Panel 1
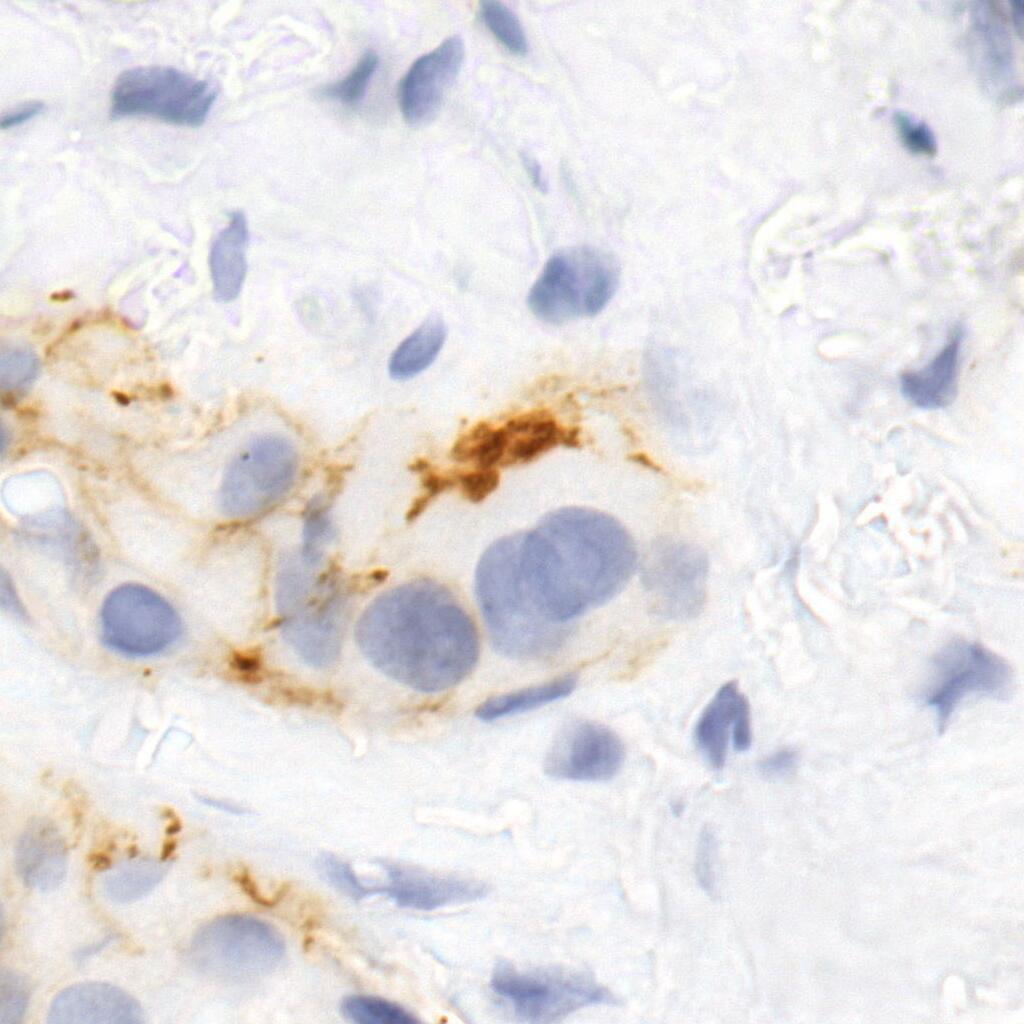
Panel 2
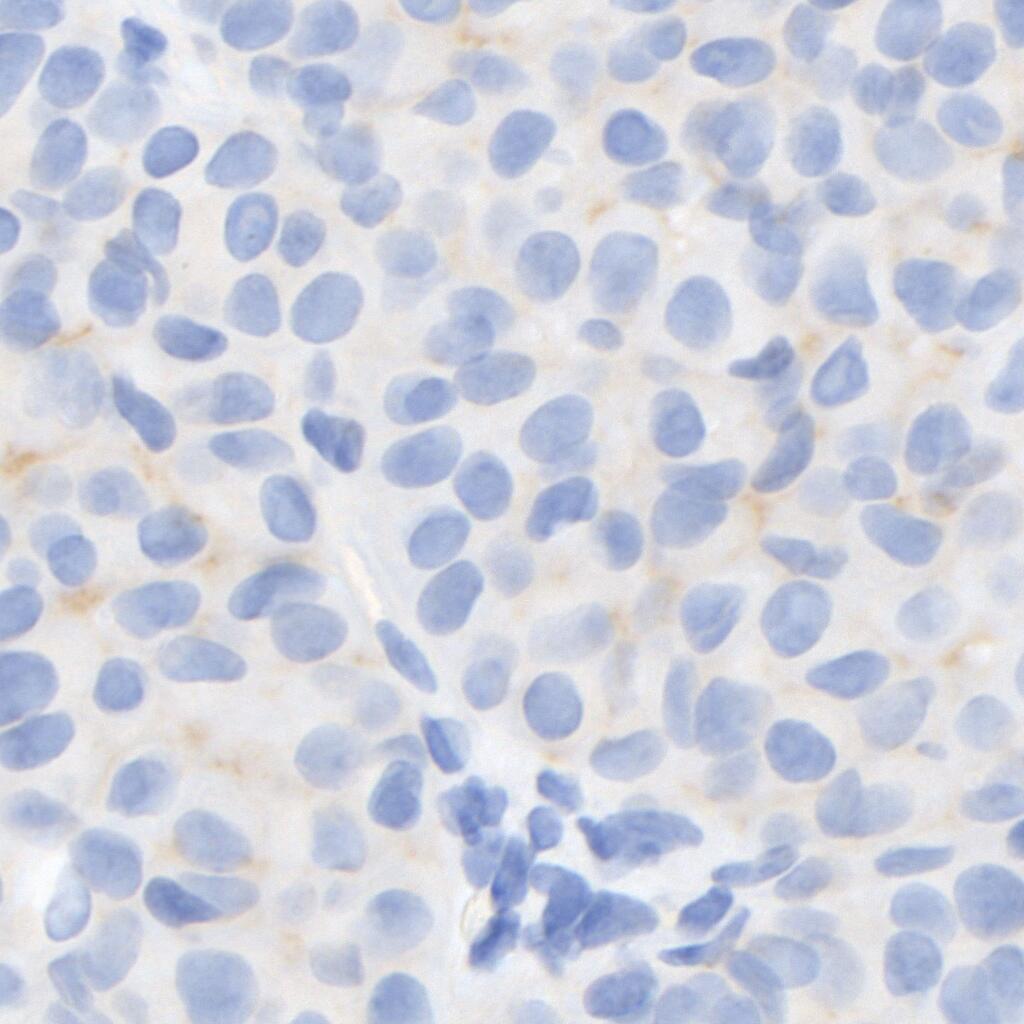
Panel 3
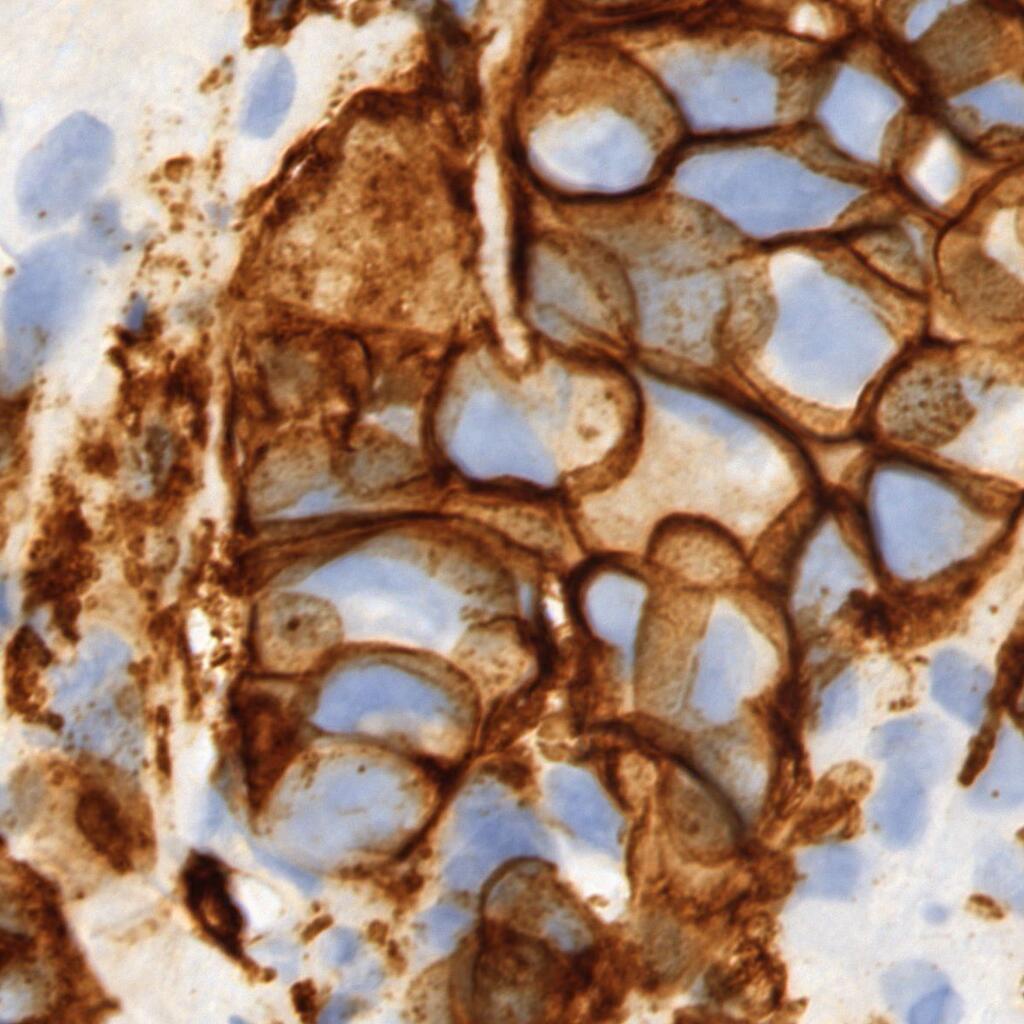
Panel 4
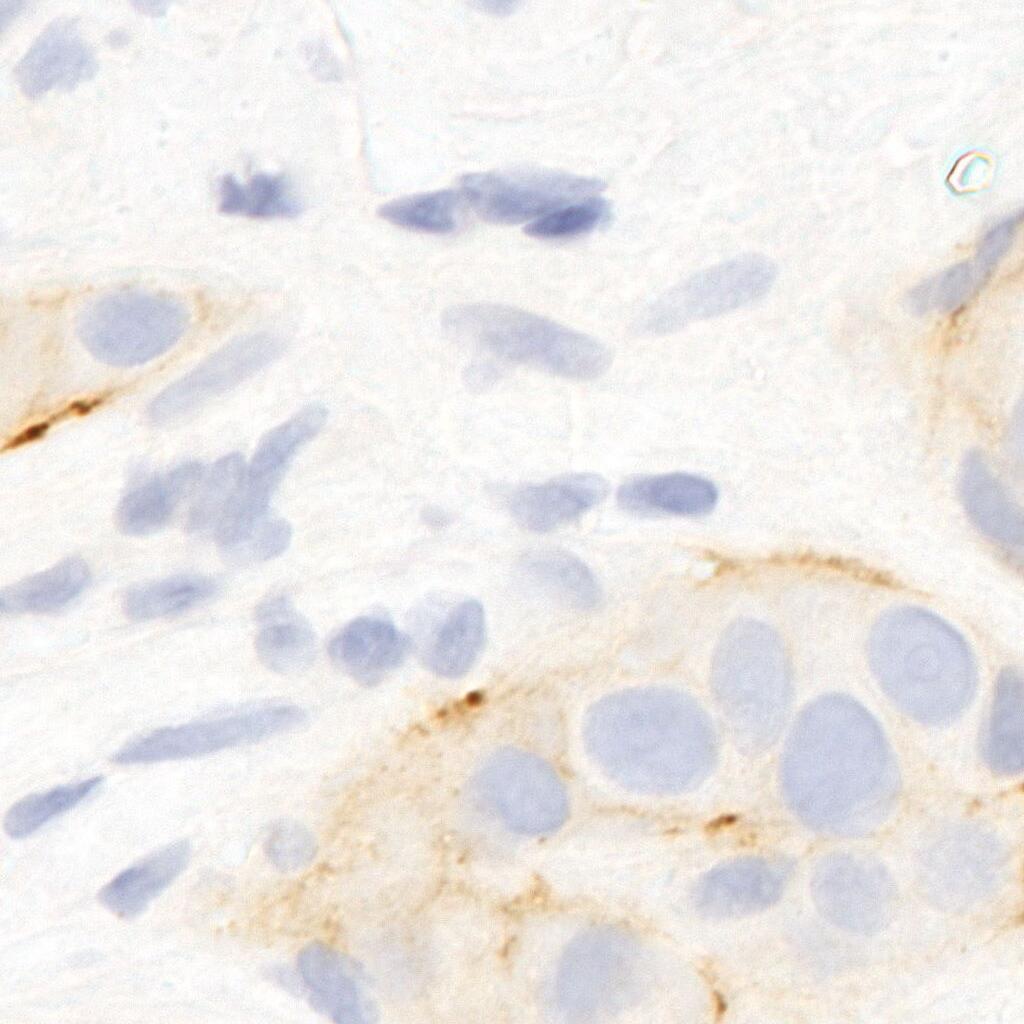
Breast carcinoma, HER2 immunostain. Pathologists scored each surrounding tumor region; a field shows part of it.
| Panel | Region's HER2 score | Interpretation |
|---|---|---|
| 1 | 1+ | negative |
| 2 | 0 | negative |
| 3 | 3+ | positive |
| 4 | 1+ | negative |